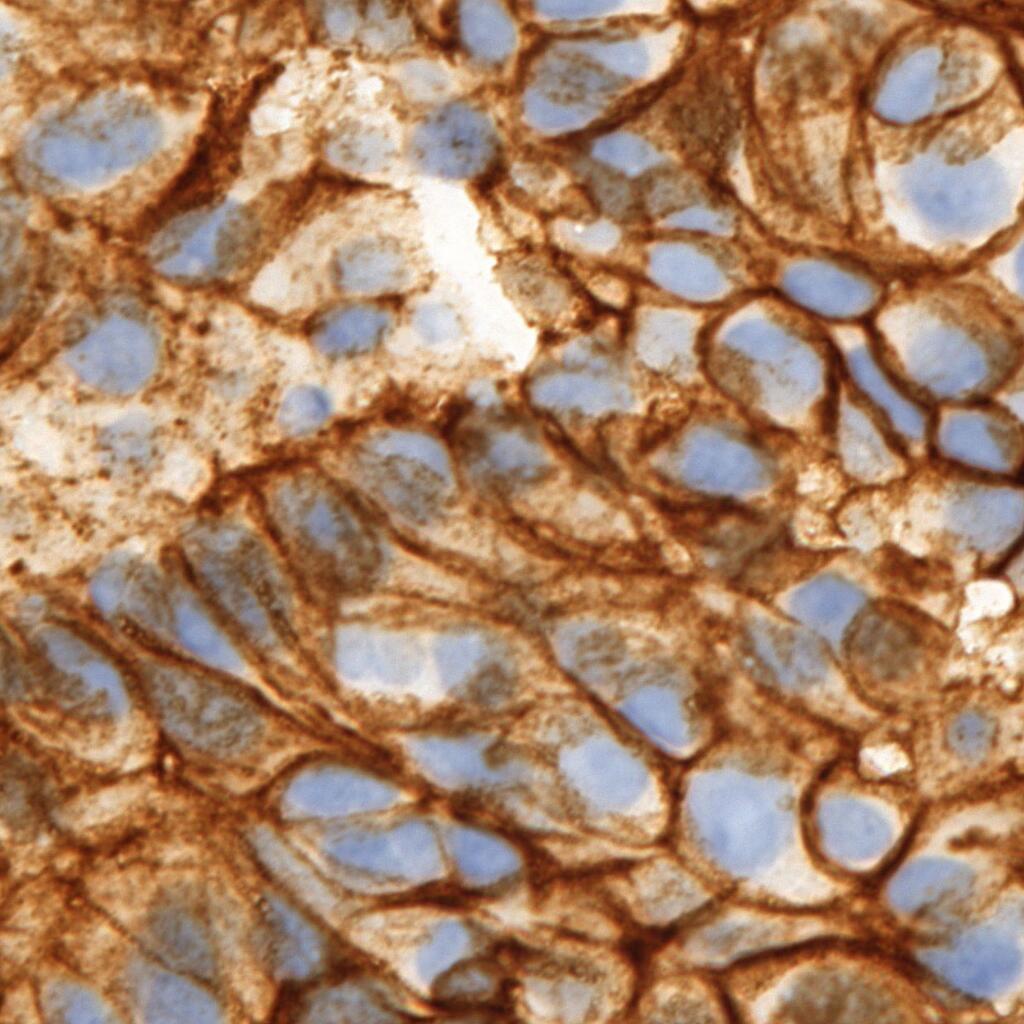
HER2 IHC of a breast tumor.
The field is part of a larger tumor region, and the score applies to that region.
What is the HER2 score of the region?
The region is positive for HER2 by immunohistochemistry (score 3+).